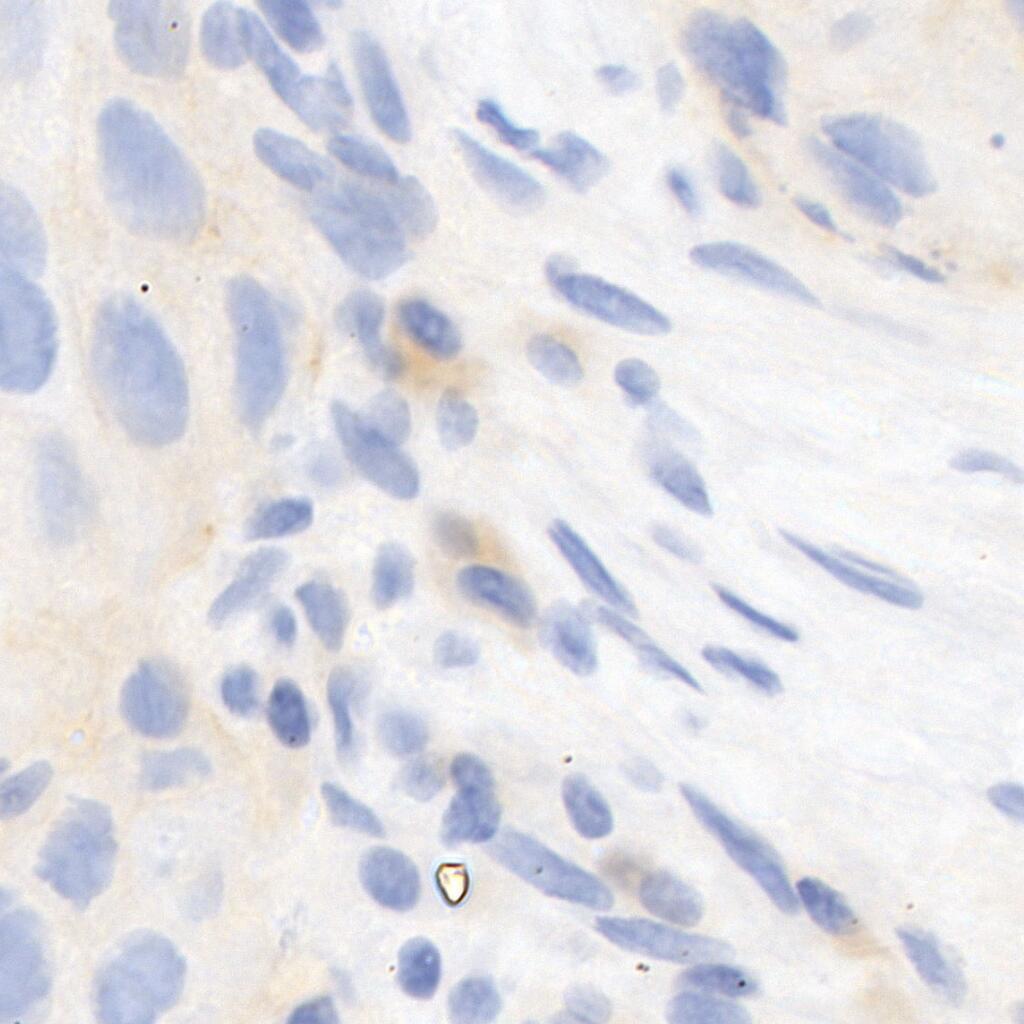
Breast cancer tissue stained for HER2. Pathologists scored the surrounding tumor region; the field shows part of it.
{"region_her2_ihc_score": "0", "interpretation": "negative"}